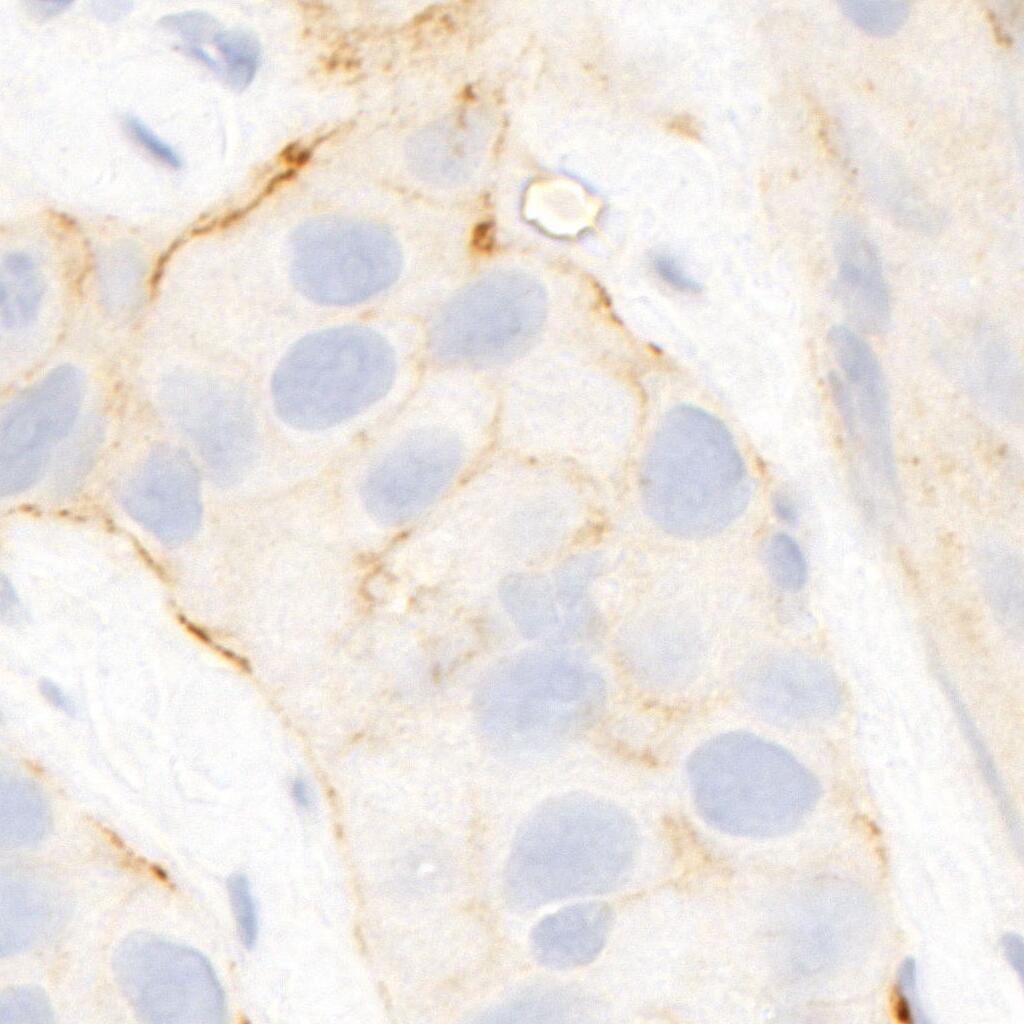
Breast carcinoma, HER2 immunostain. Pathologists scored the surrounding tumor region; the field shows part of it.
{"region_her2_ihc_score": "1+", "interpretation": "negative"}